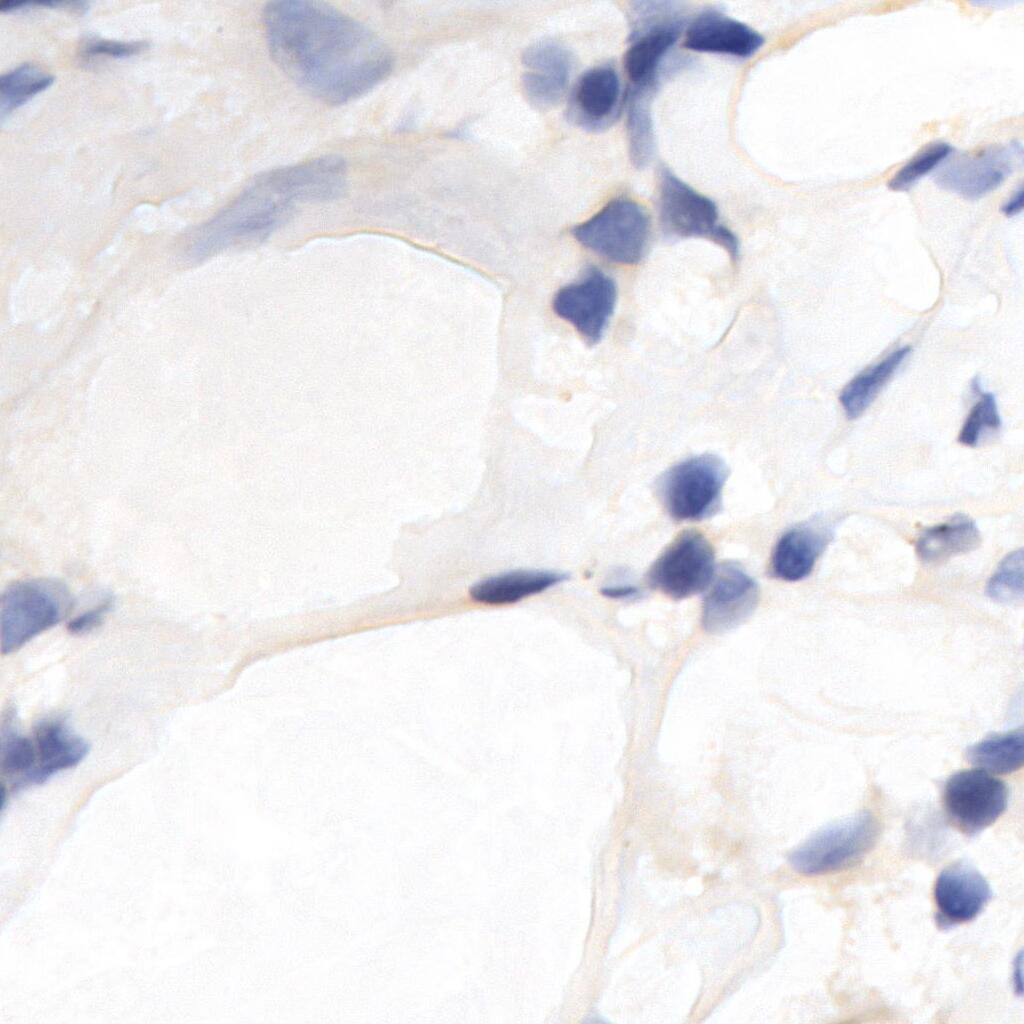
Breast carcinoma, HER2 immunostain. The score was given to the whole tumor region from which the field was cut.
Region's HER2 IHC score: 0
Interpretation: negative